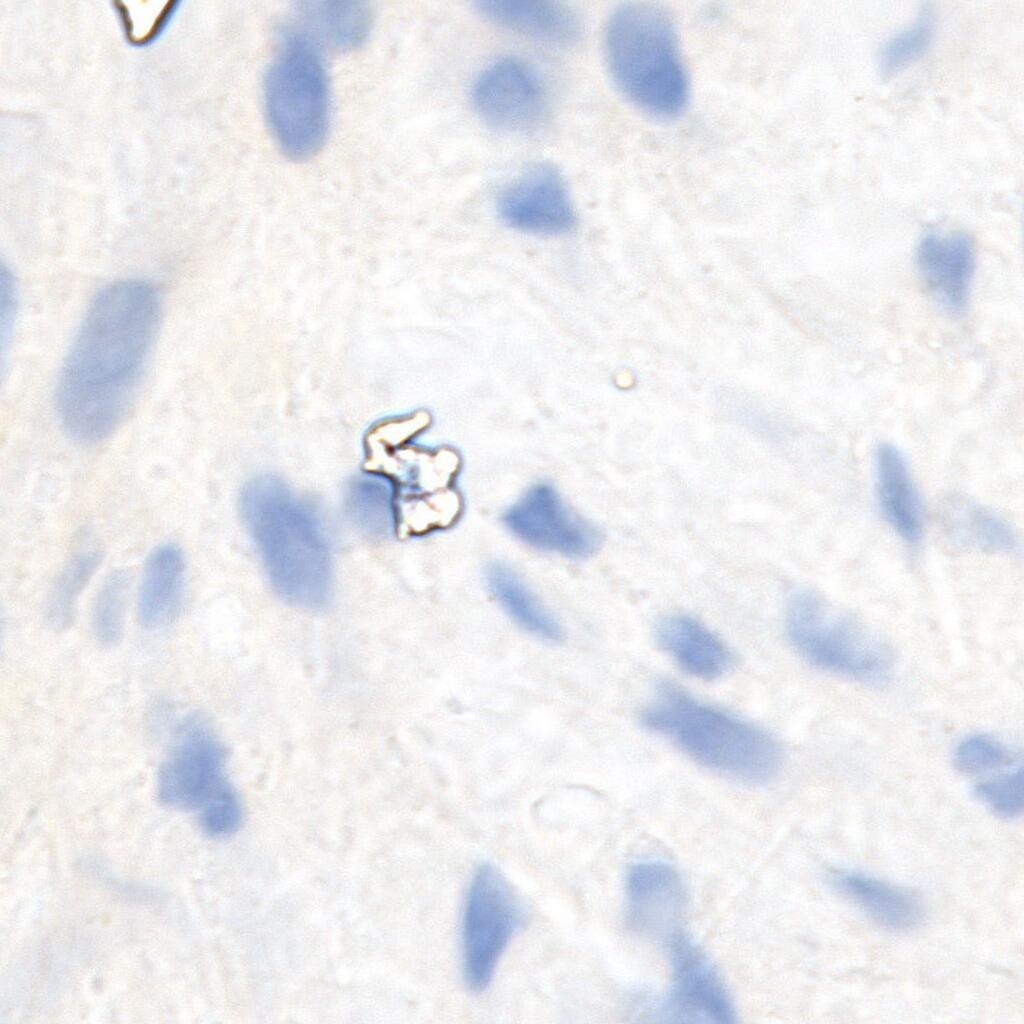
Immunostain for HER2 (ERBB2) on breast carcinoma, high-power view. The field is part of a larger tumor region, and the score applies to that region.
IHC score of the tumor region: 0 (negative). A patient's HER2 score is read over the whole tumor, not one field.